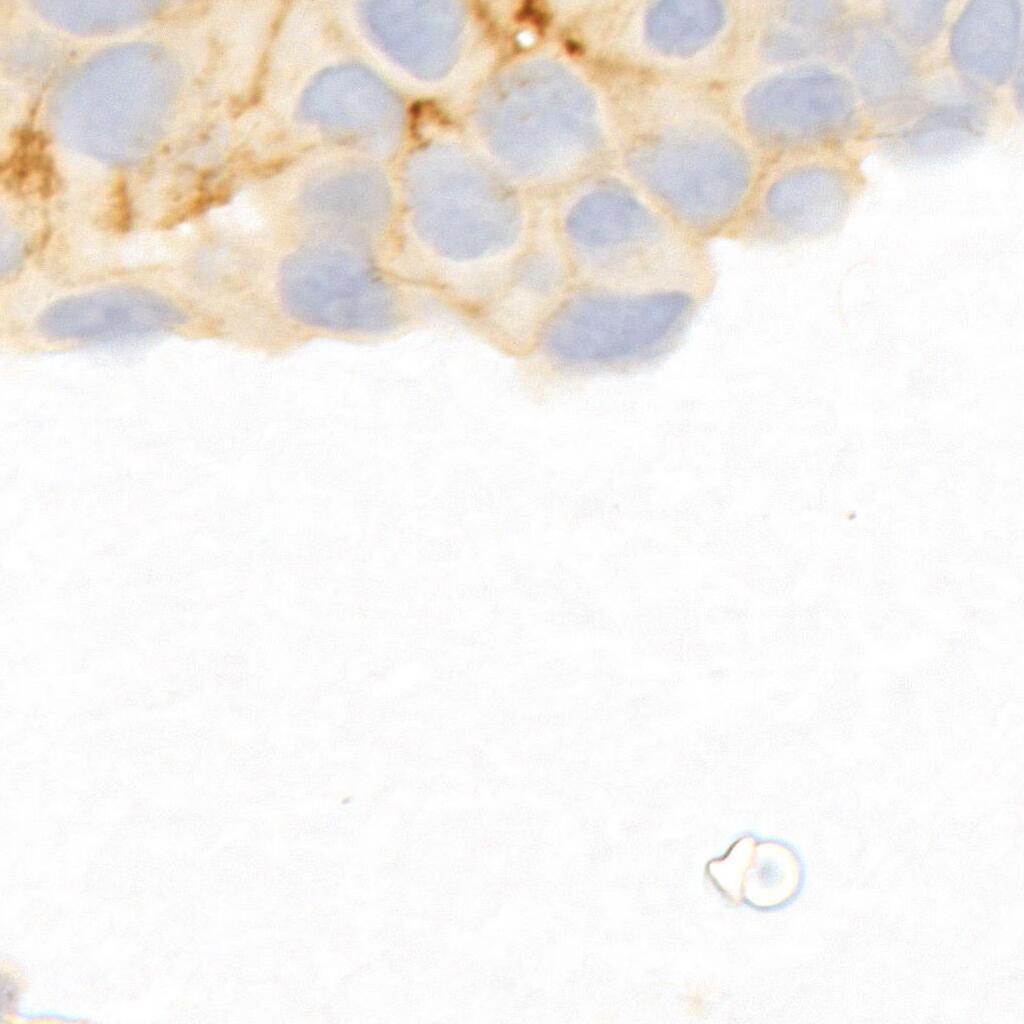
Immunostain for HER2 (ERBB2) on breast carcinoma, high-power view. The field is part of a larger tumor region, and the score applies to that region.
IHC score of the tumor region: 1+
Interpretation: negative